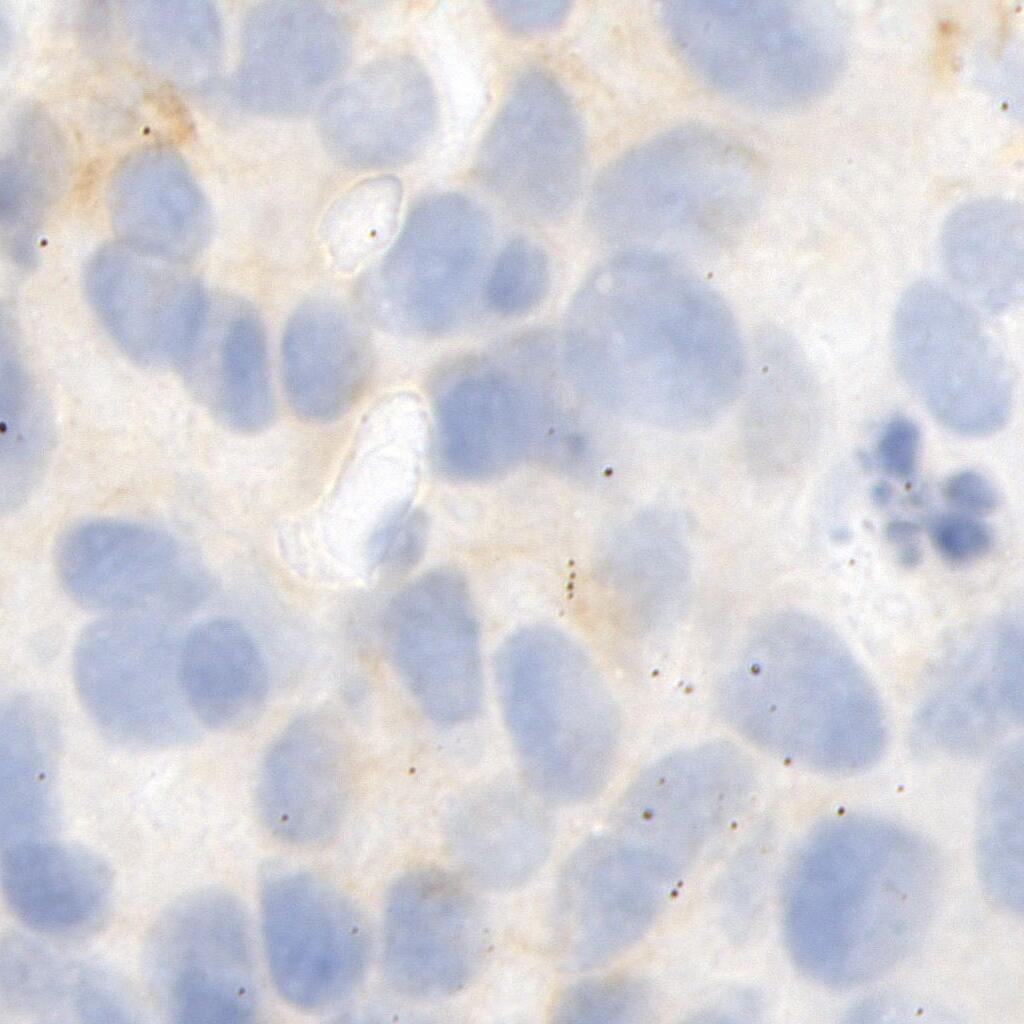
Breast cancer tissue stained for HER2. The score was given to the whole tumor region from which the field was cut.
IHC score of the tumor region: 0
Interpretation: negative